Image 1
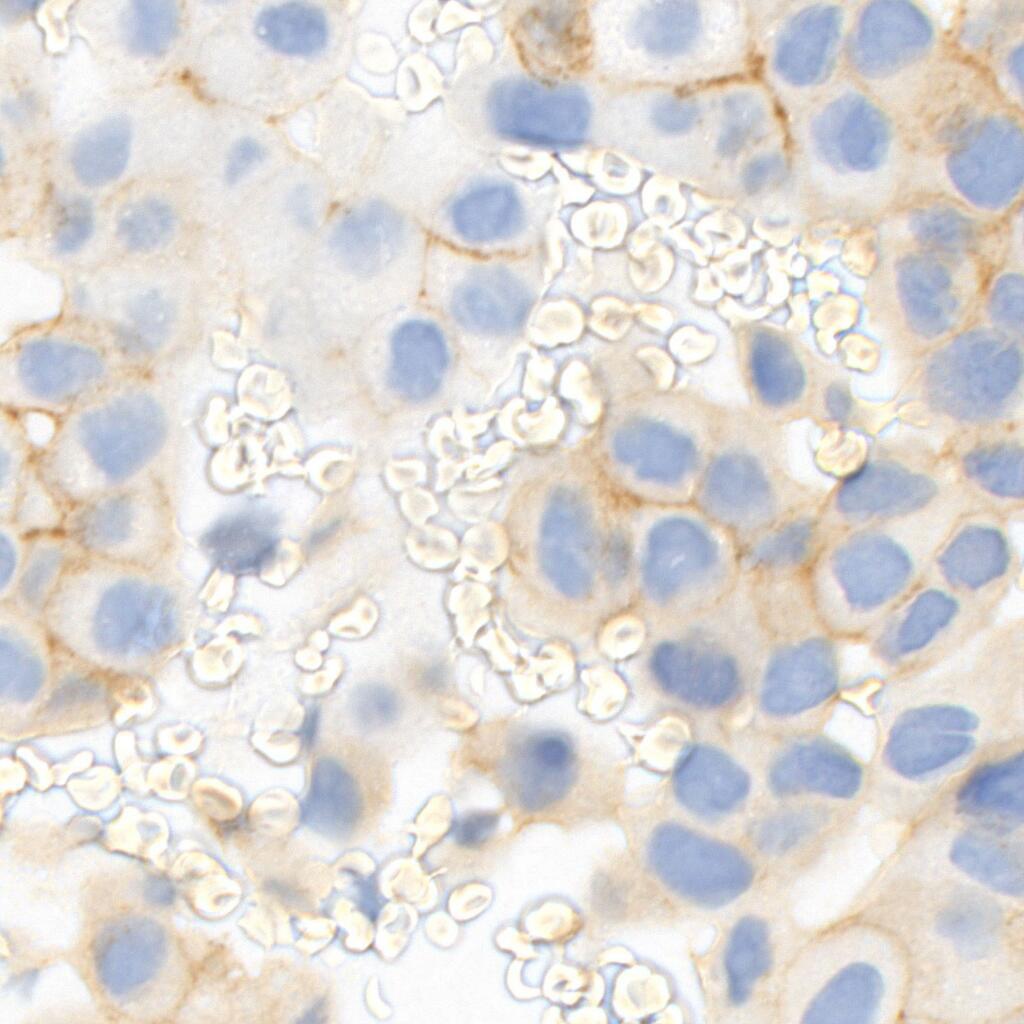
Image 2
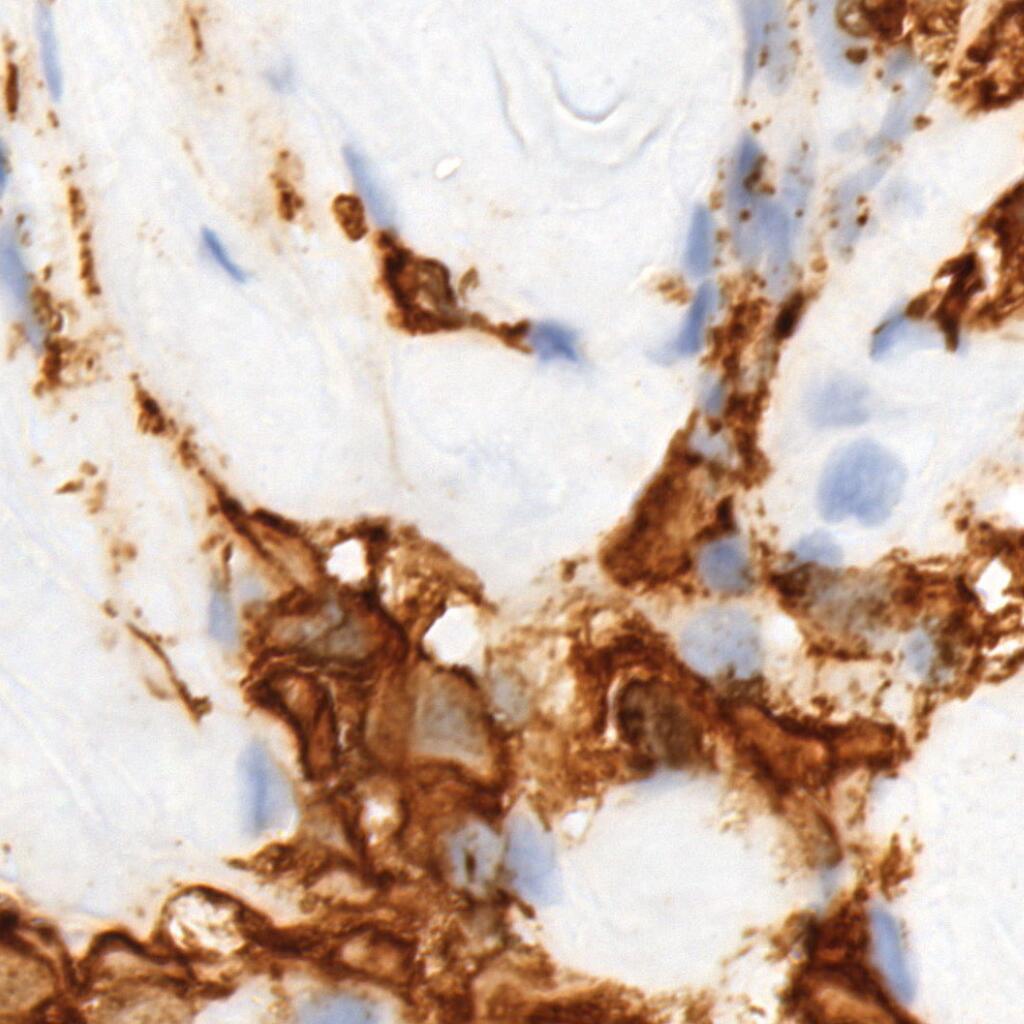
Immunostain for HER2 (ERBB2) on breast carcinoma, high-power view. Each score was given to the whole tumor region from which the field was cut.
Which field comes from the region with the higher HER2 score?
The region of Image 2 (3+) scores higher than the region of Image 1 (1+).
Image 1: negative.
Image 2: positive.